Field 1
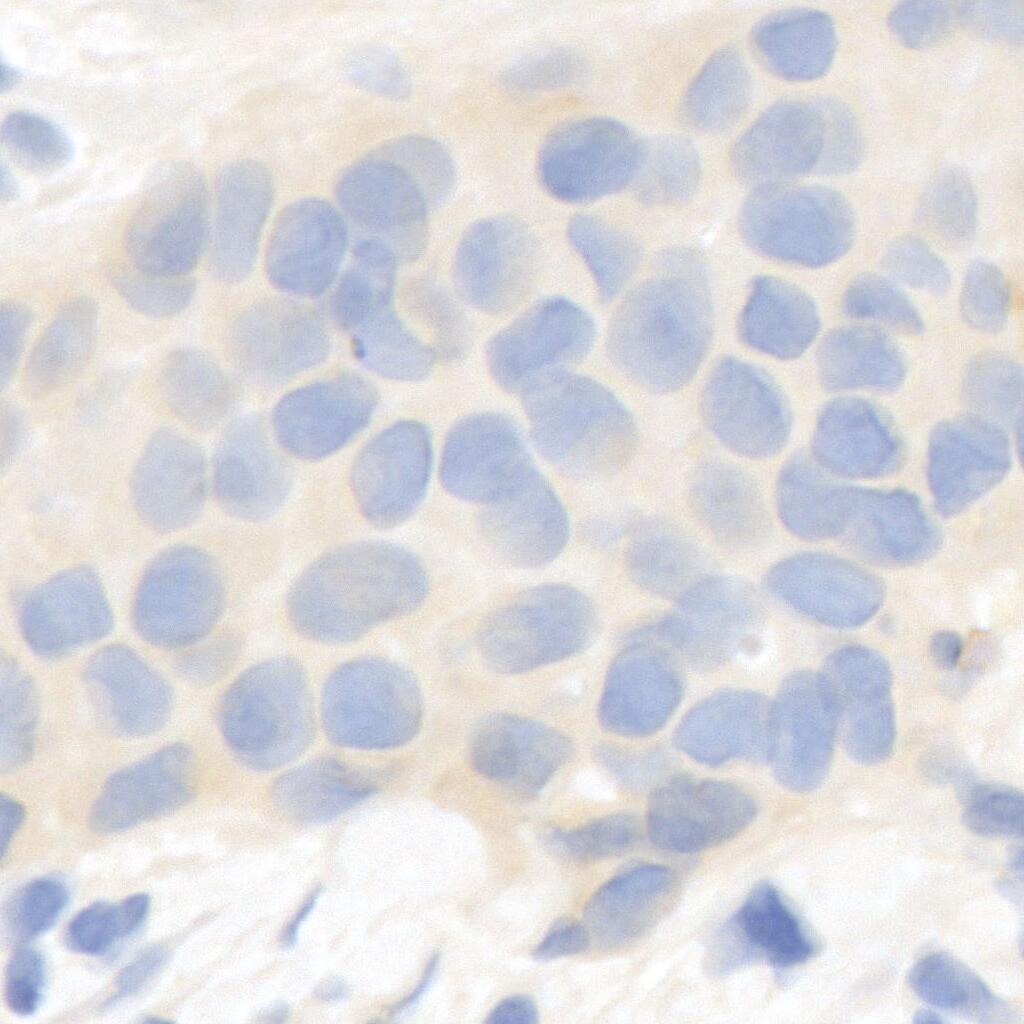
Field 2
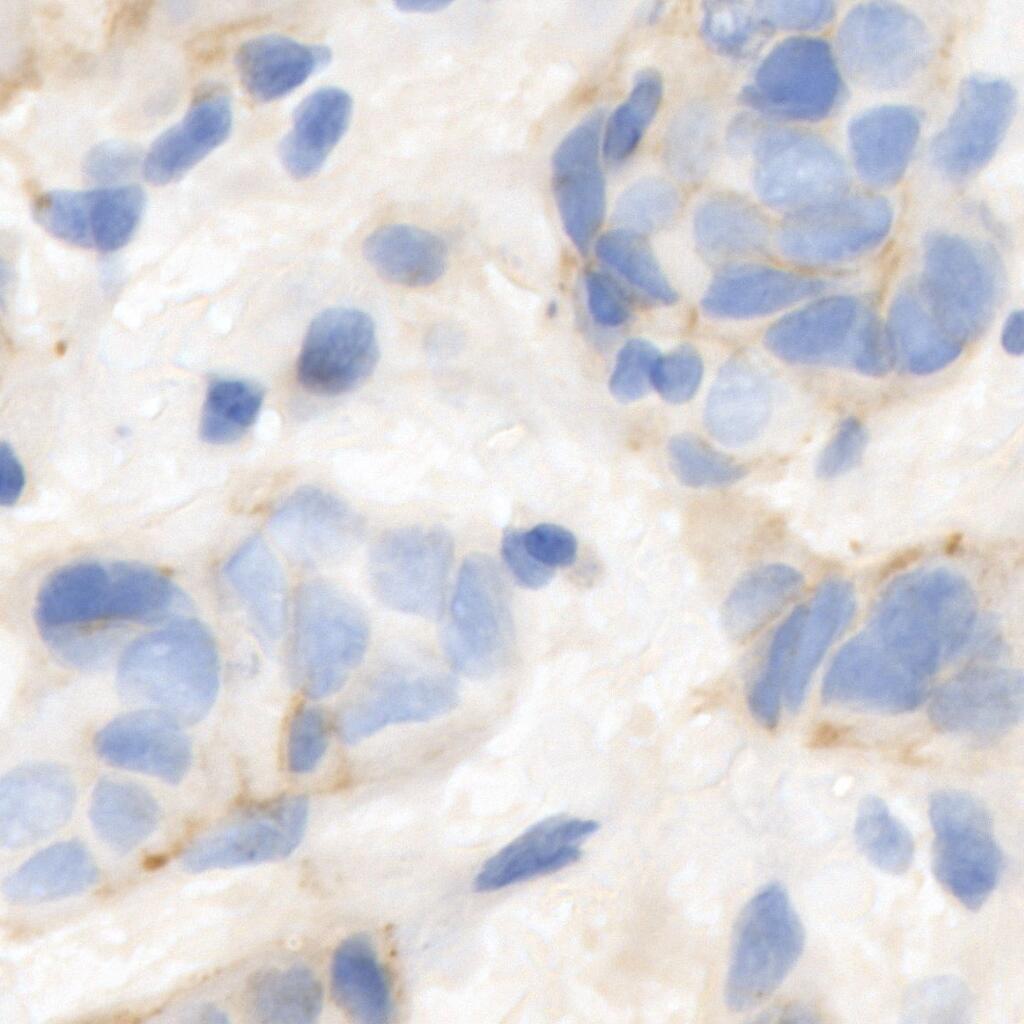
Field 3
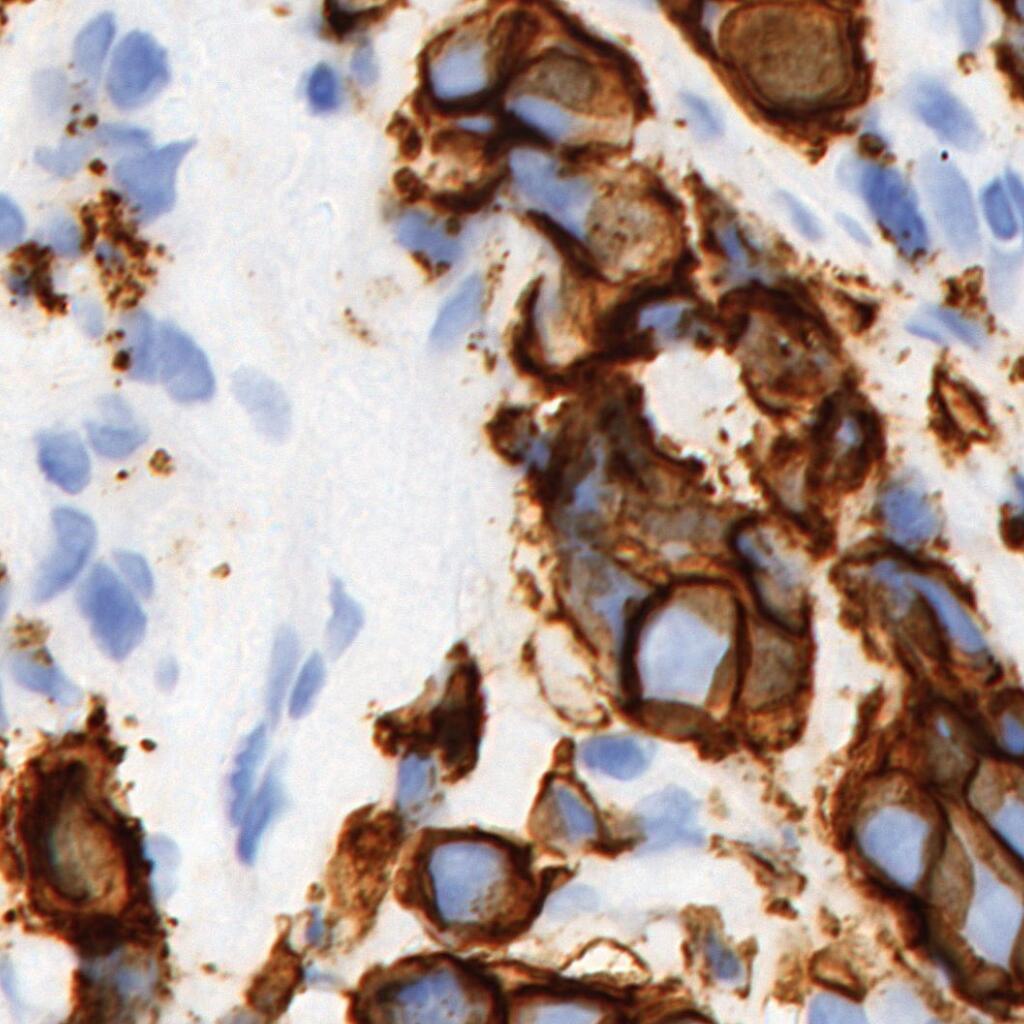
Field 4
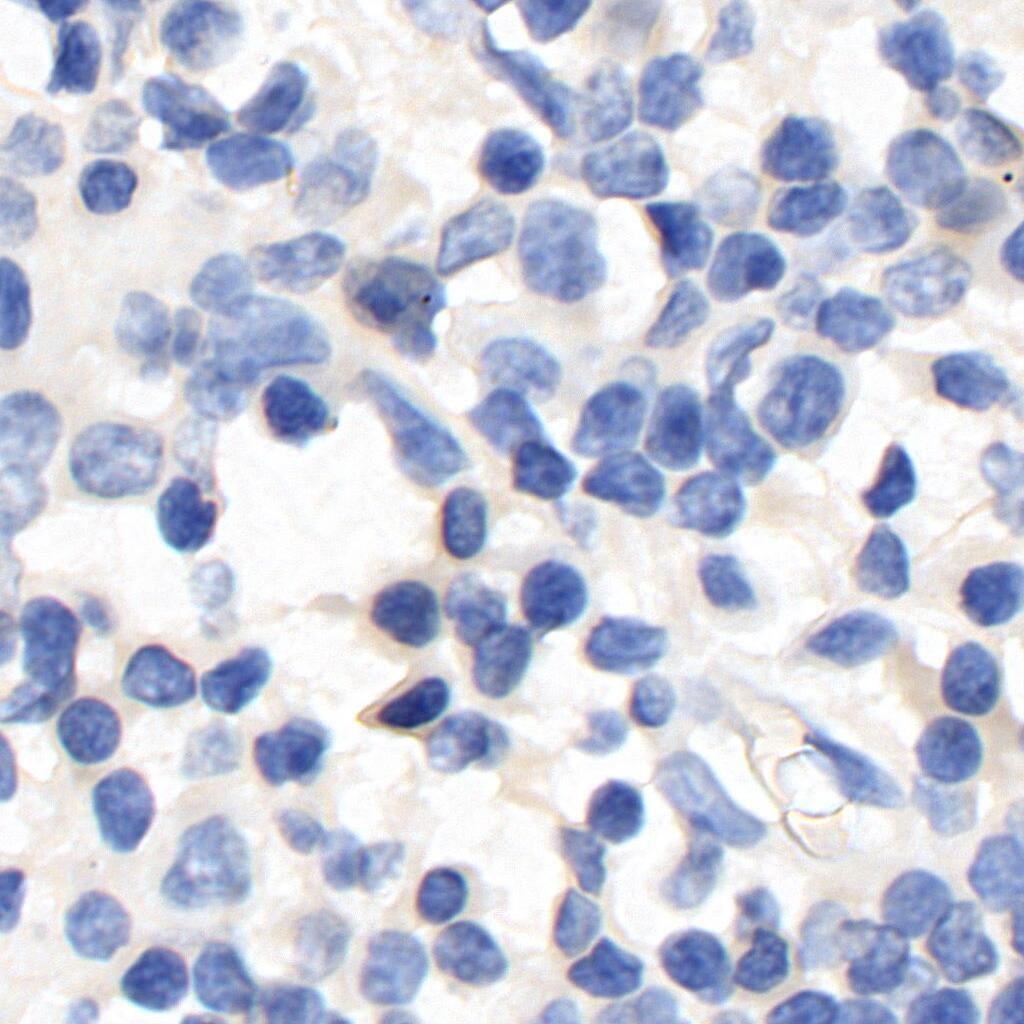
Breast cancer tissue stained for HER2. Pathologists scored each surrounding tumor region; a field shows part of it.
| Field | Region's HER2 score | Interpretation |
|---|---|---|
| 1 | 0 | negative |
| 2 | 1+ | negative |
| 3 | 3+ | positive |
| 4 | 0 | negative |